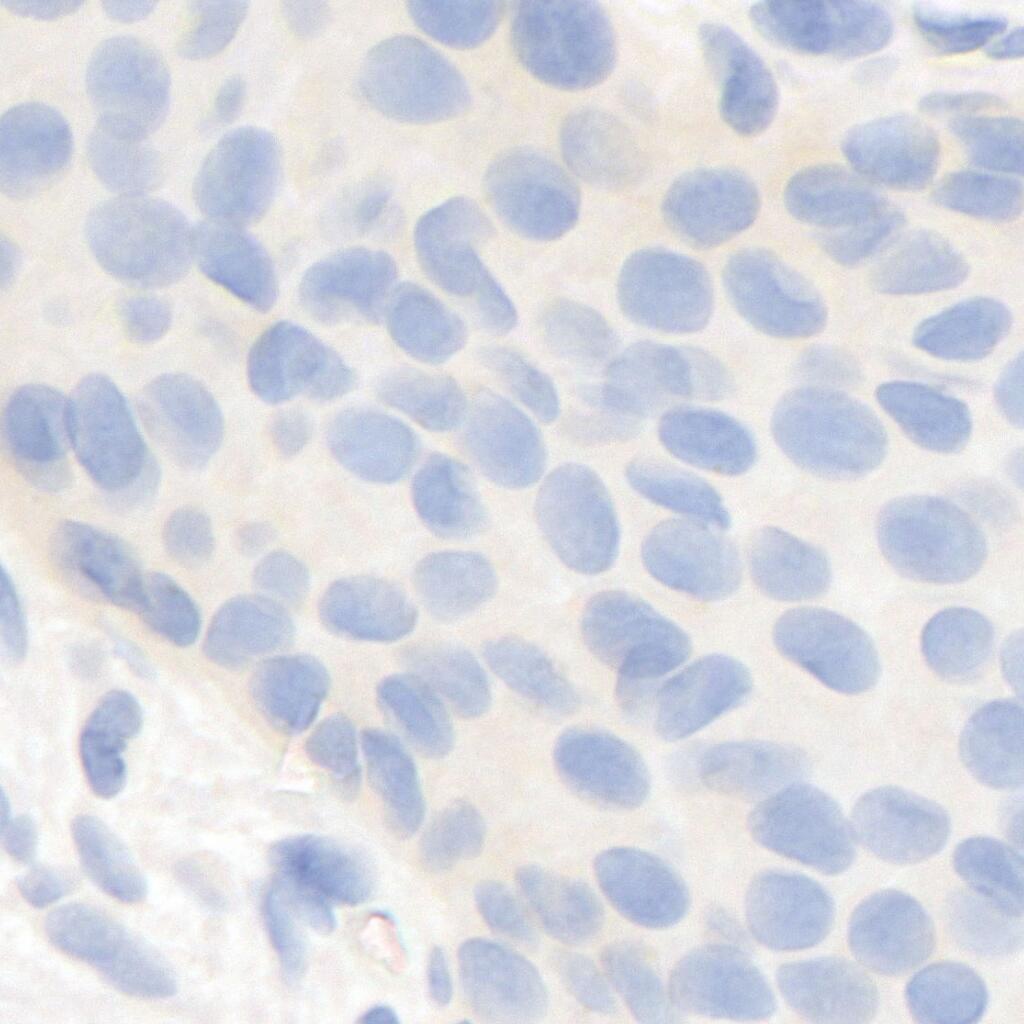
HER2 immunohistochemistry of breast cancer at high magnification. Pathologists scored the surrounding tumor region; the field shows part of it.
HER2 score of the region: 0
Interpretation: negative